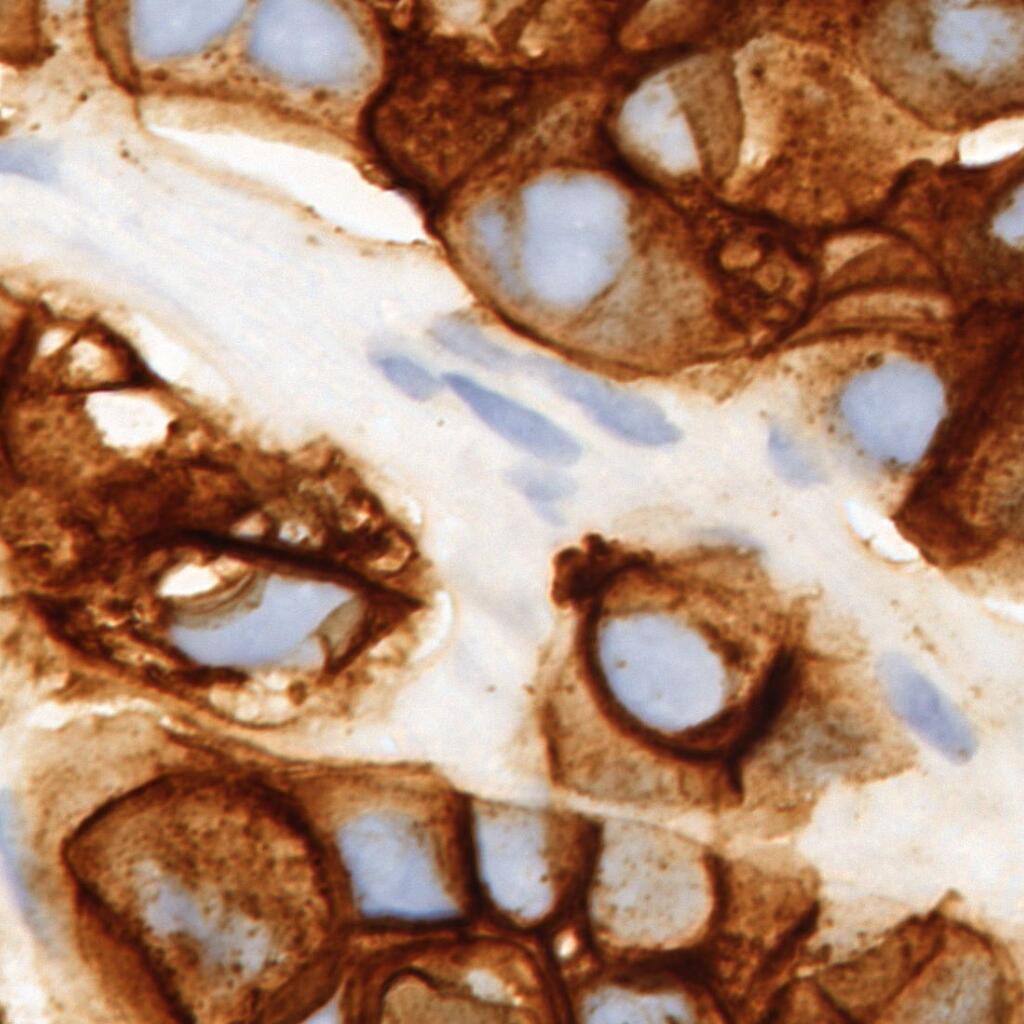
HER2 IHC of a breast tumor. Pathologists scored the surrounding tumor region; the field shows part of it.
{"region_her2_ihc_score": "3+", "interpretation": "positive"}